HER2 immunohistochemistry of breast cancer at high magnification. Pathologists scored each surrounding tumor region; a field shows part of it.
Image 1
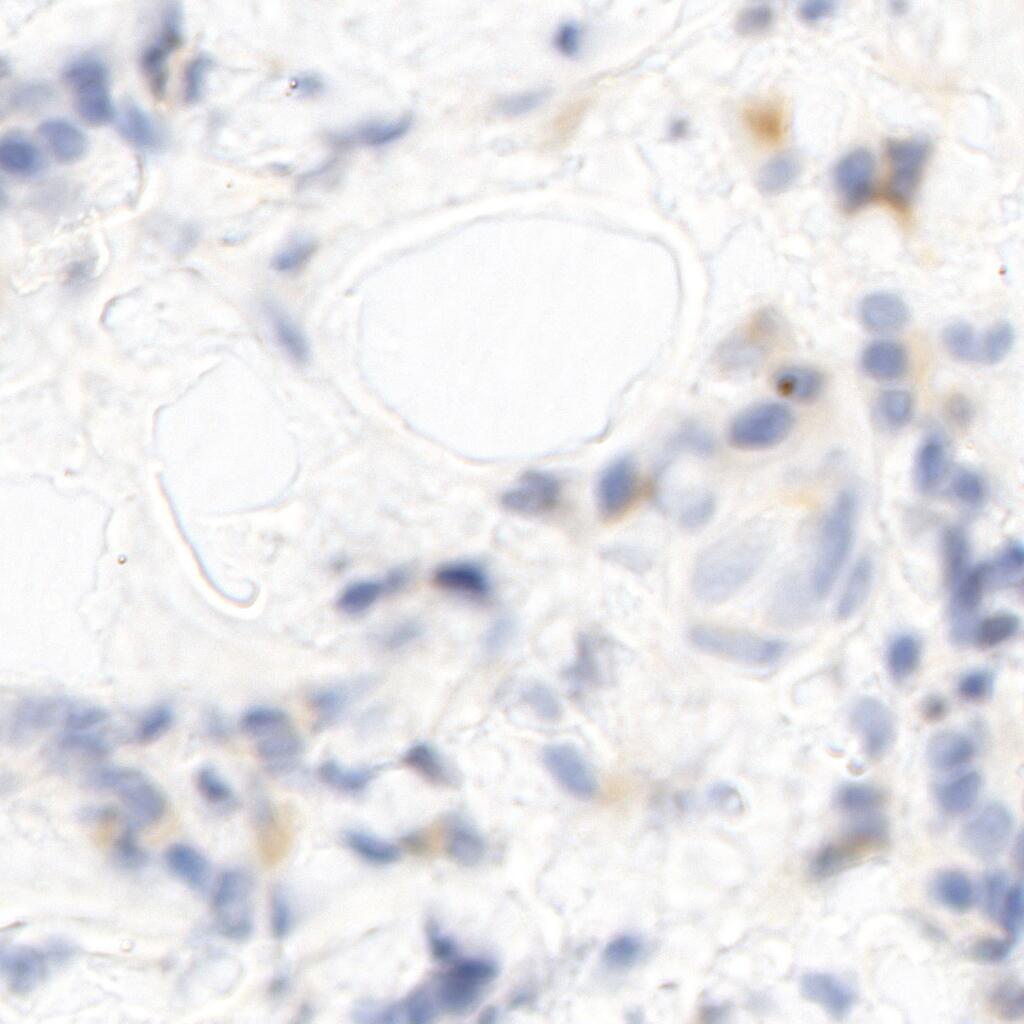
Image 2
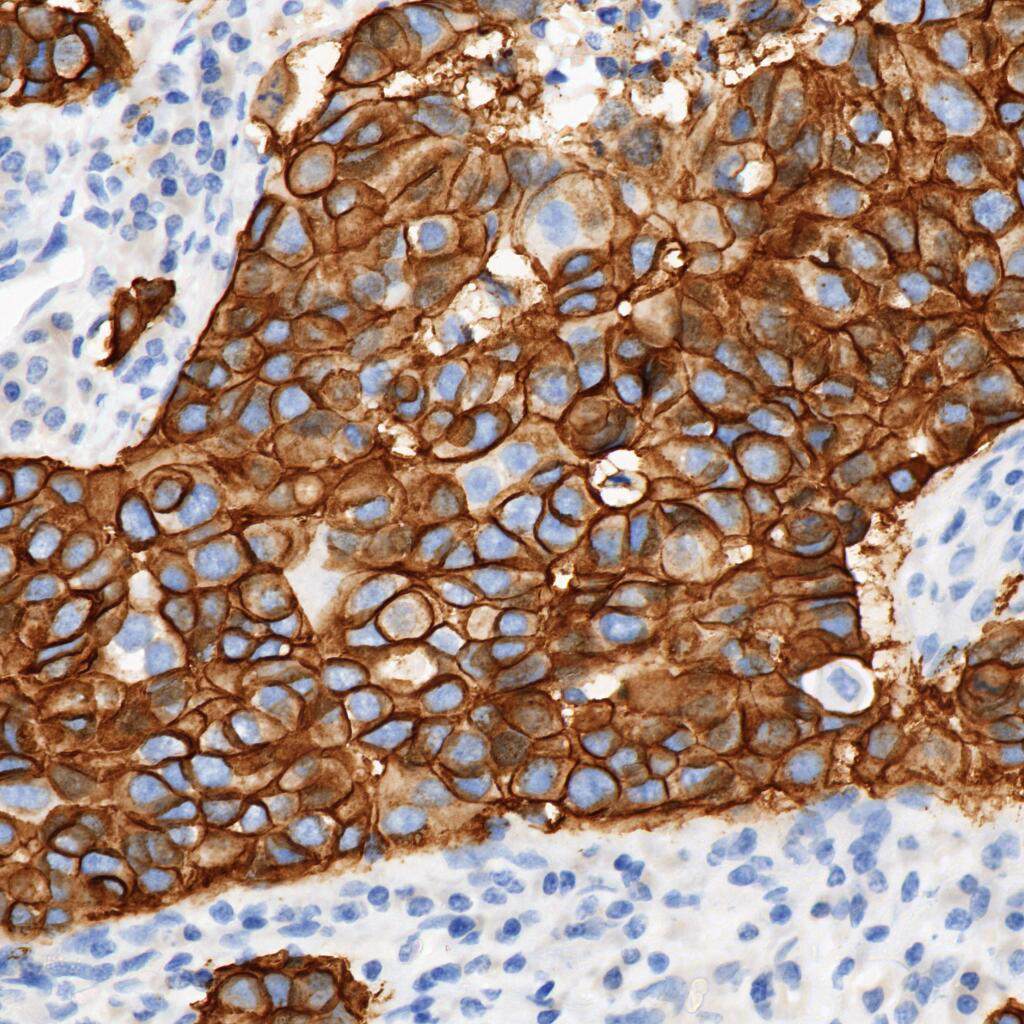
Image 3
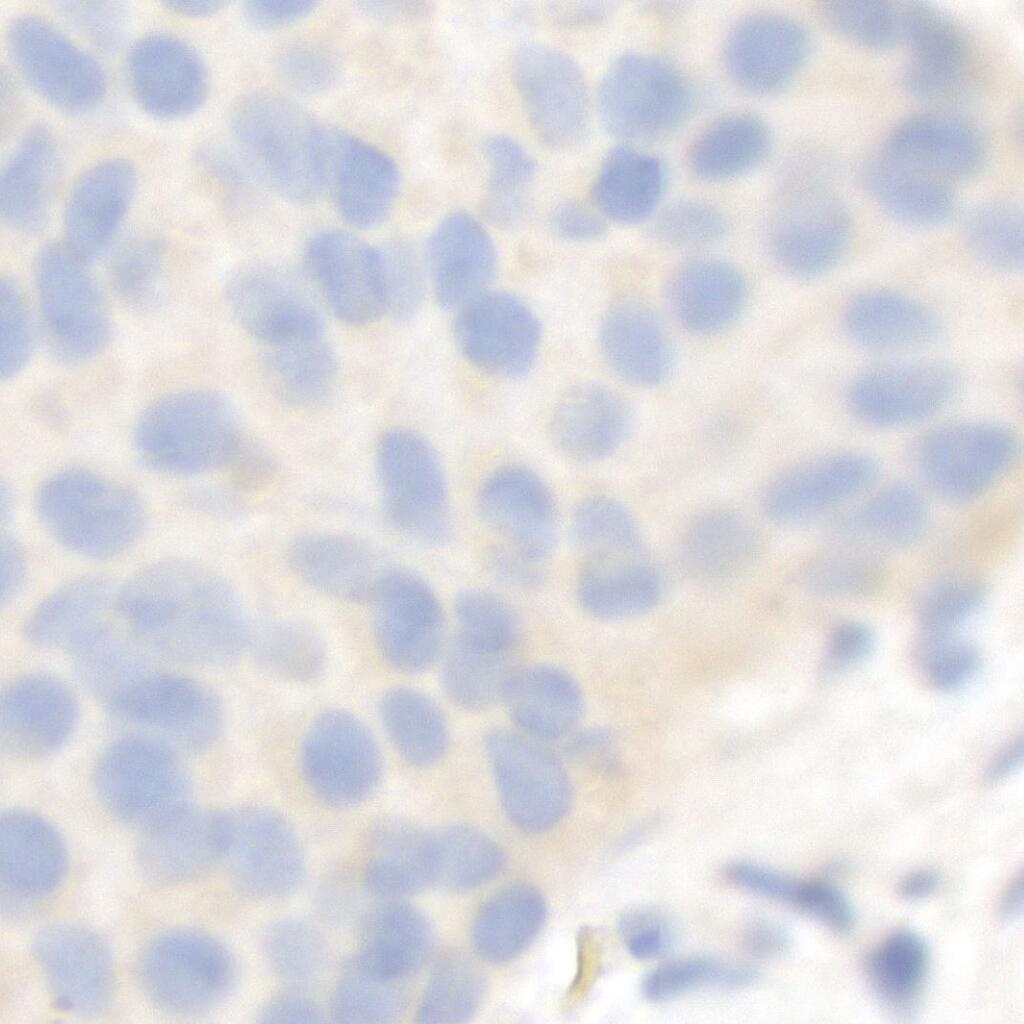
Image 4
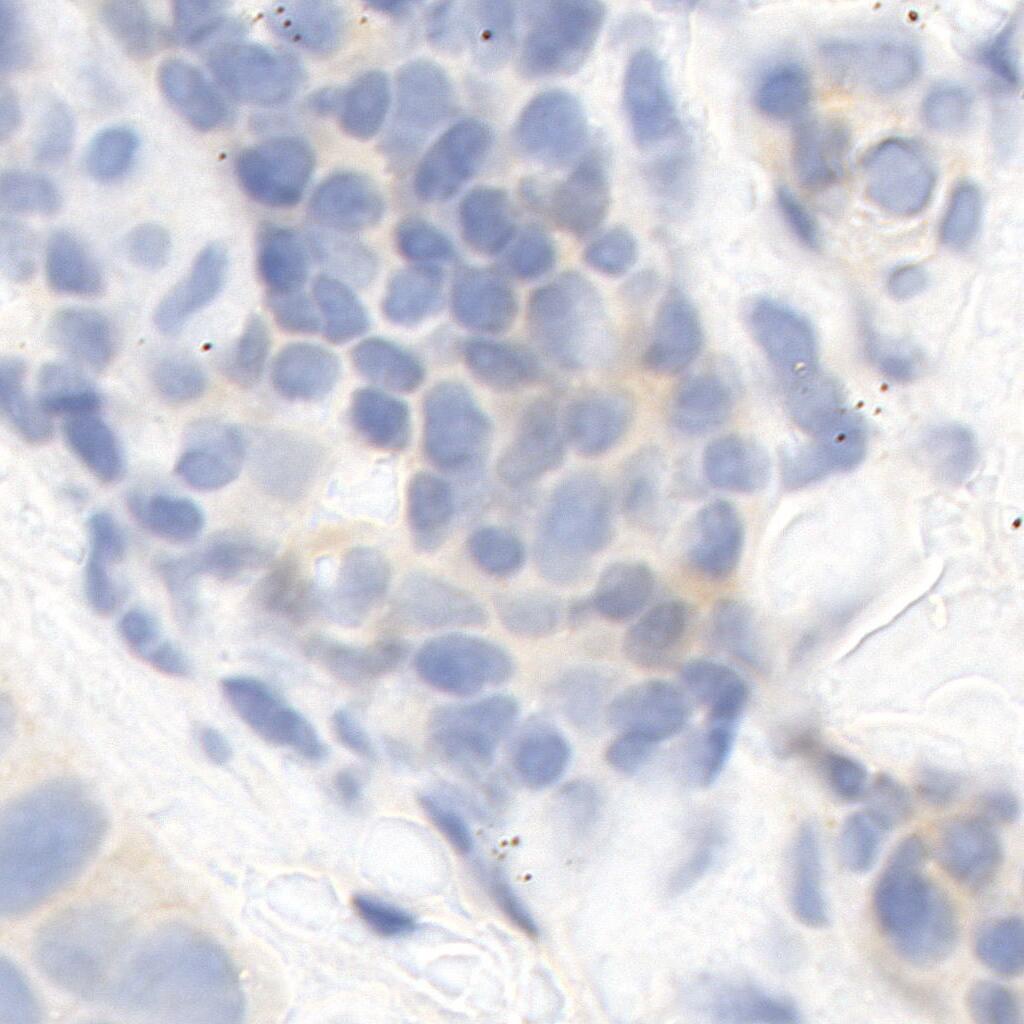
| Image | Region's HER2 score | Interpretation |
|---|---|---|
| 1 | 0 | negative |
| 2 | 3+ | positive |
| 3 | 0 | negative |
| 4 | 0 | negative |